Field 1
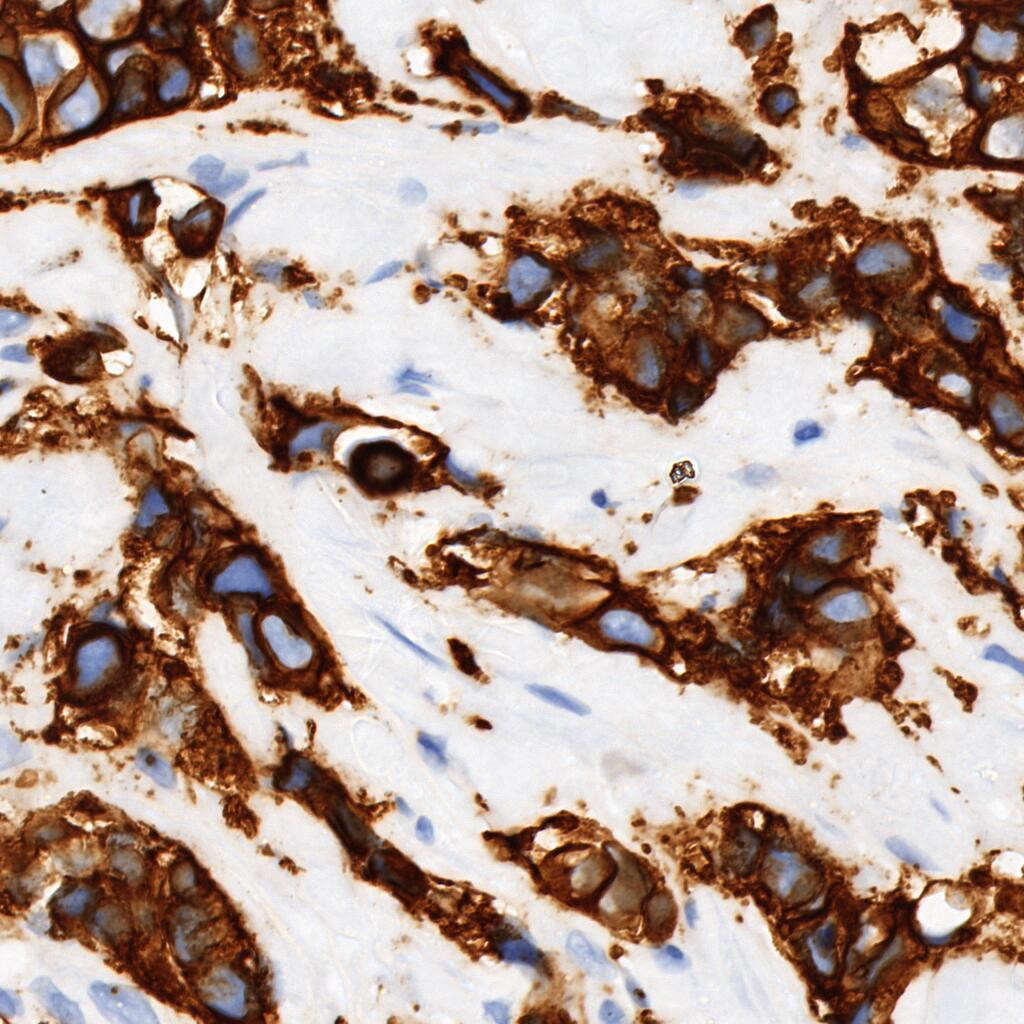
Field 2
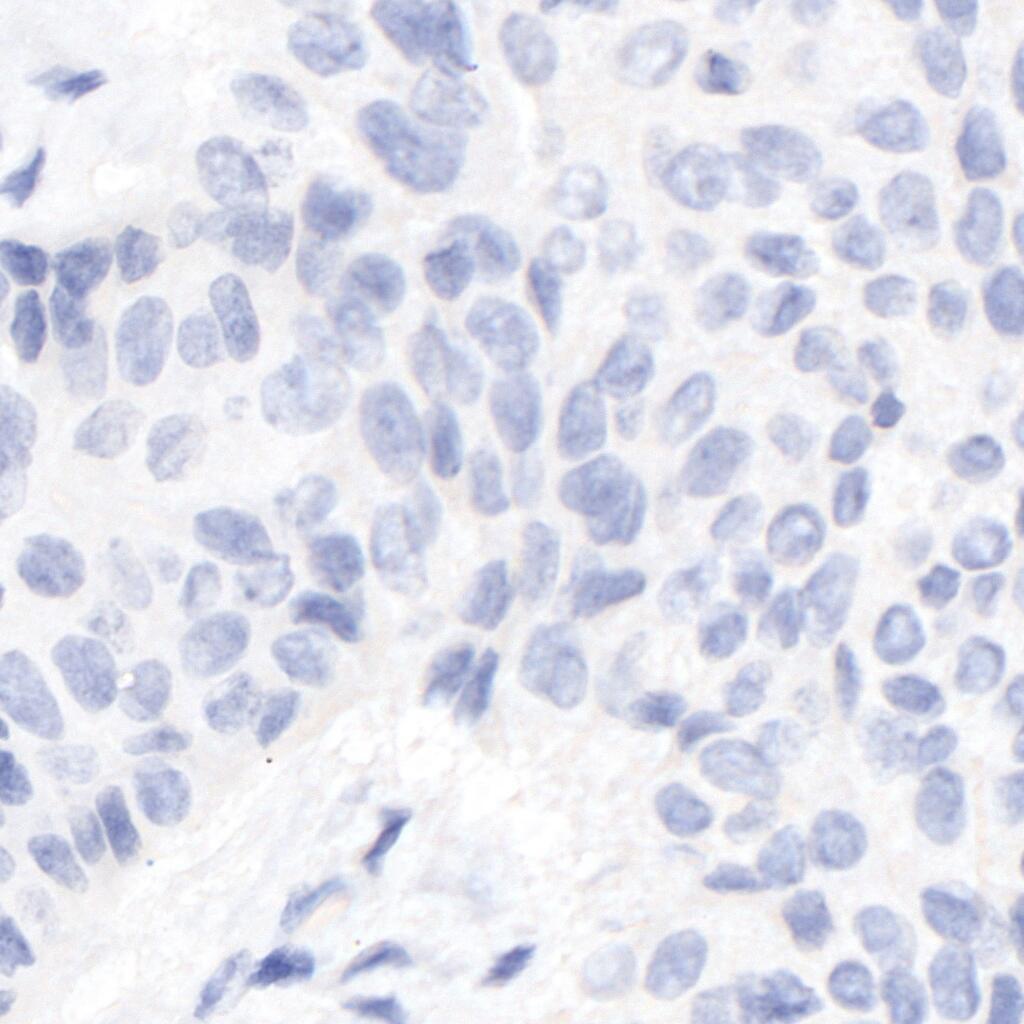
HER2 immunohistochemistry of breast cancer at high magnification.
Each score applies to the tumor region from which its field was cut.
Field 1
HER2 score of the region: 3+, positive.
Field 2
IHC score of the tumor region: 0, negative.